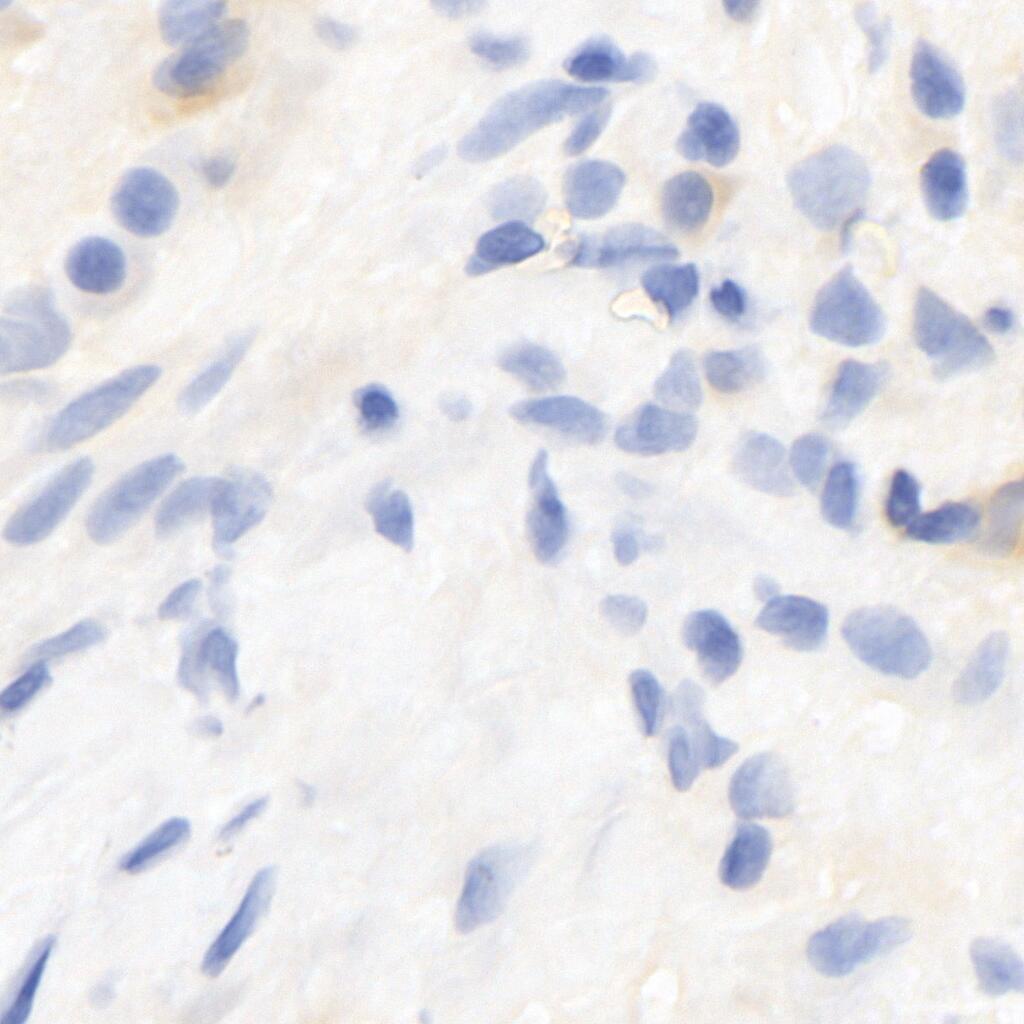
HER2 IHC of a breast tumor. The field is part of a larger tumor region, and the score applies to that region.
The region is negative for HER2 by immunohistochemistry (score 0). A patient's HER2 score is read over the whole tumor, not one field.